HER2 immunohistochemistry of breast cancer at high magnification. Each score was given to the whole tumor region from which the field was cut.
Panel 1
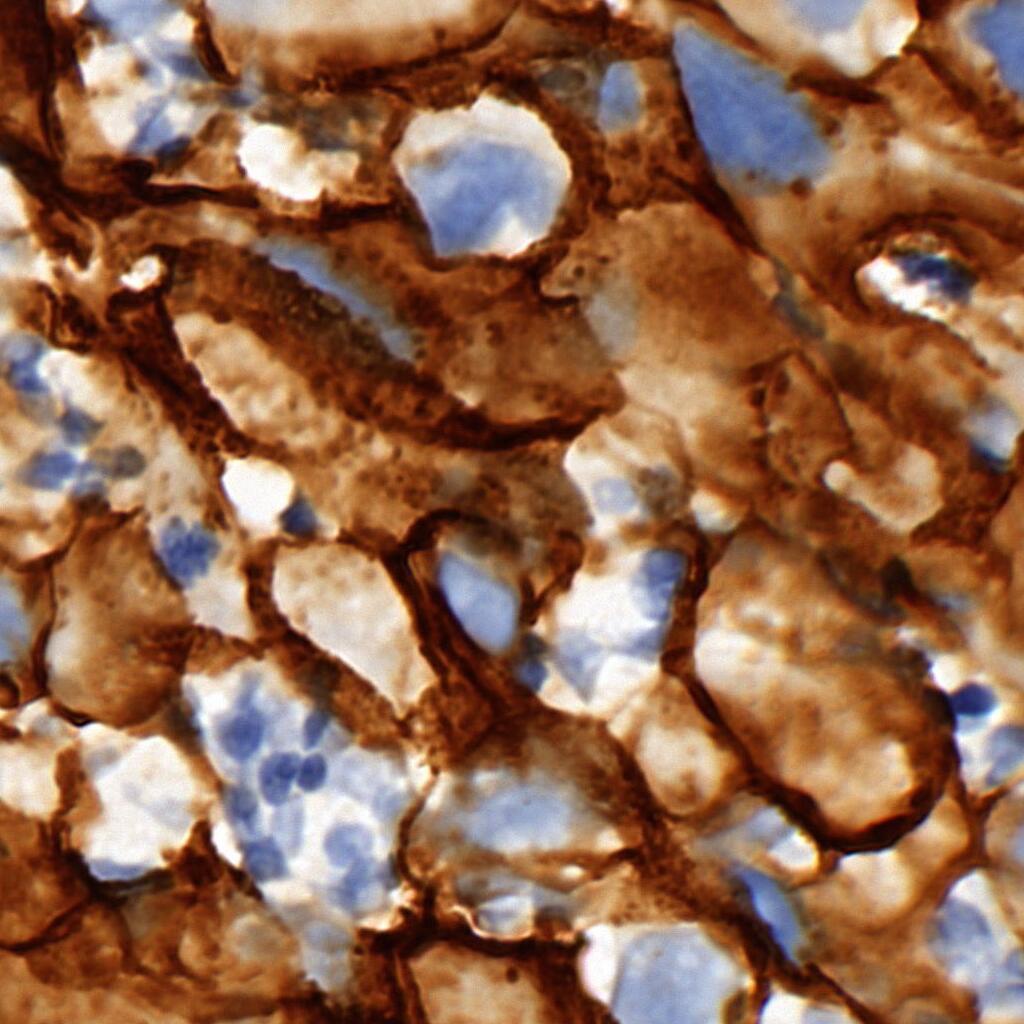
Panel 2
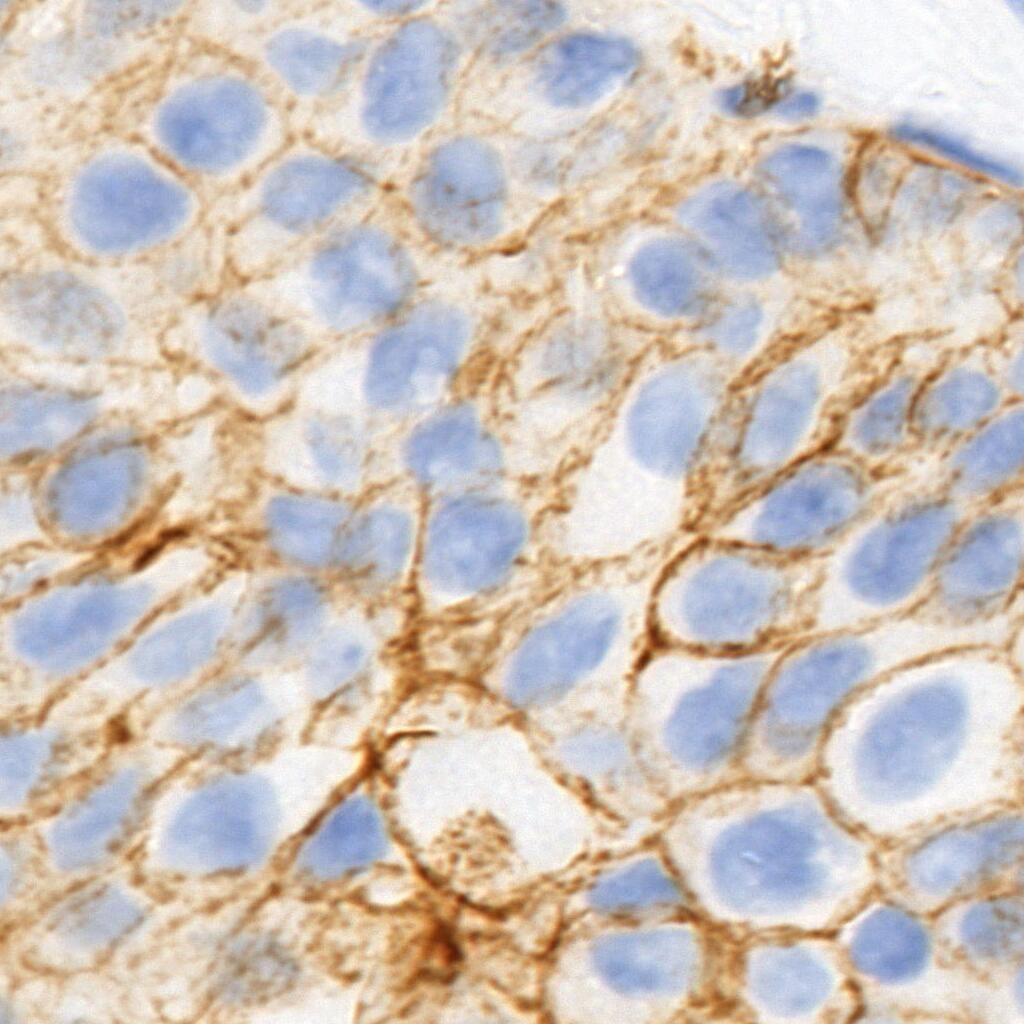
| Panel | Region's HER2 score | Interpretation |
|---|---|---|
| 1 | 3+ | positive |
| 2 | 2+ | equivocal |